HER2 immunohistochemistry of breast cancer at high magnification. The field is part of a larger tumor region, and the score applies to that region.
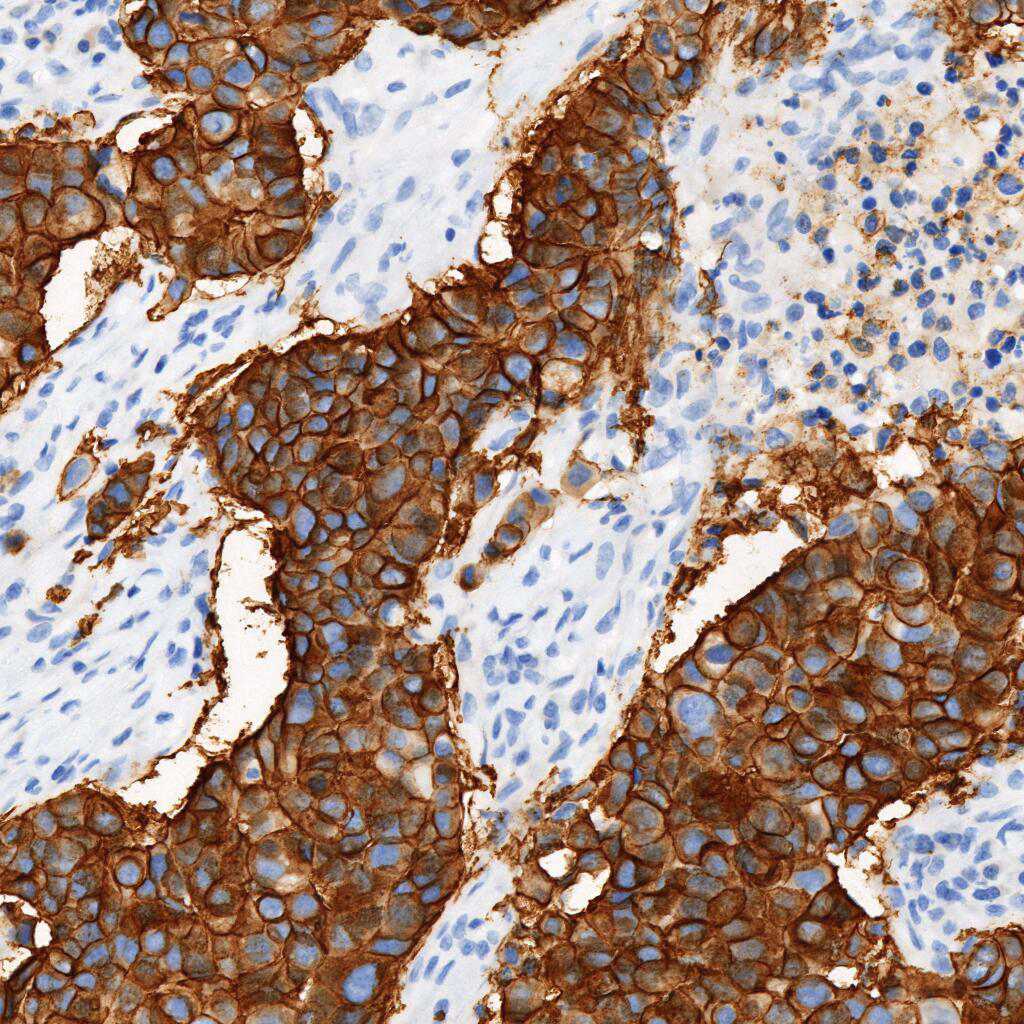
{"region_her2_score": "3+", "interpretation": "positive"}